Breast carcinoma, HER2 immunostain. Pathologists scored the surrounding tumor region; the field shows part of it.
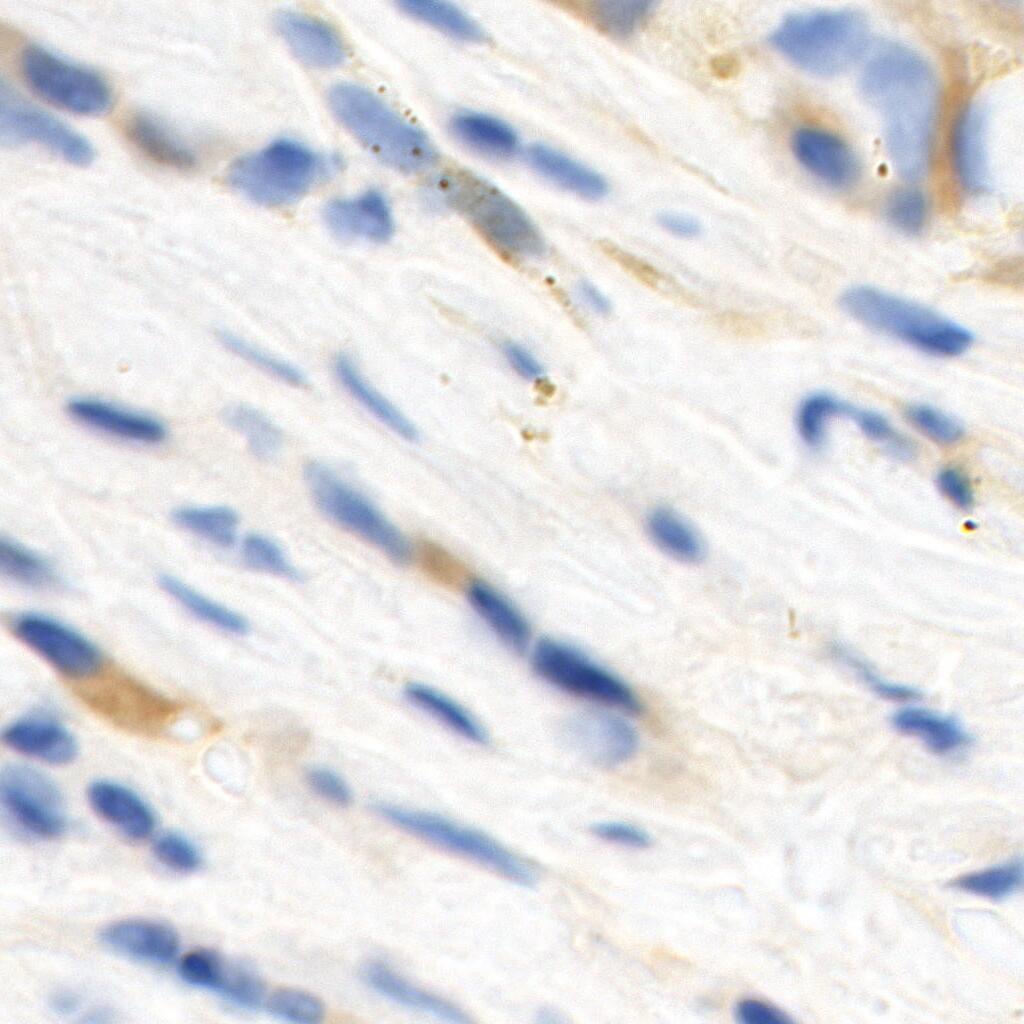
HER2 score of the region: 0
Interpretation: negative